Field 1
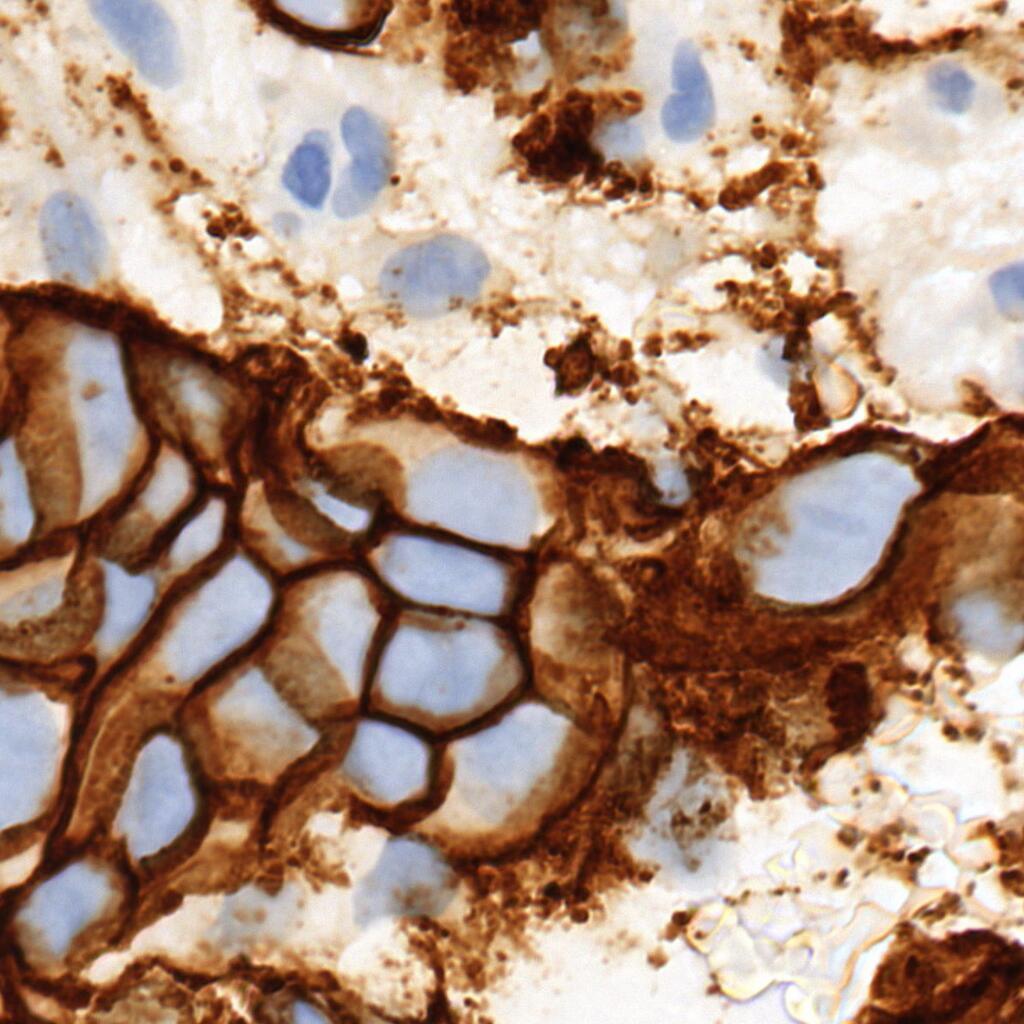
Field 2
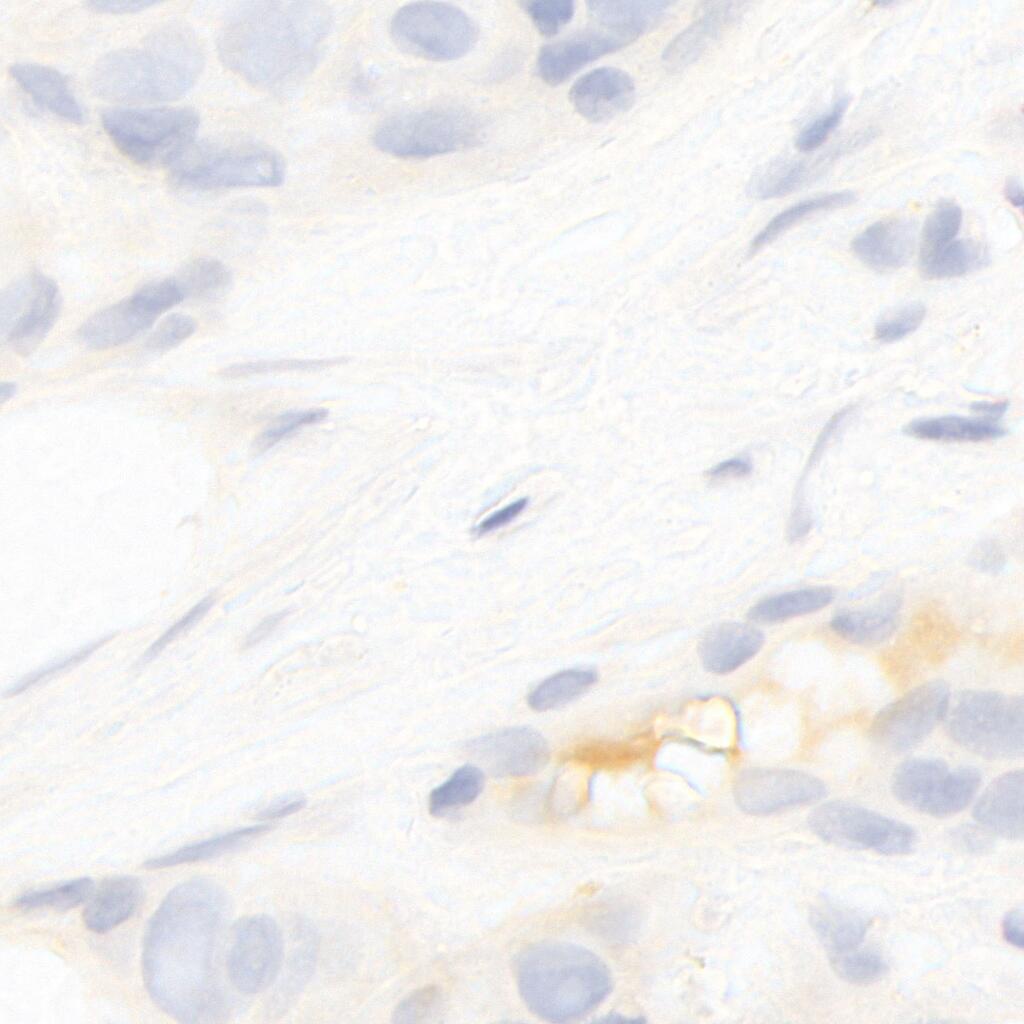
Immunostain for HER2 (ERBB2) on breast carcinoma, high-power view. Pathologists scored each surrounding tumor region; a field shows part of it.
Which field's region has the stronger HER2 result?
The region of Field 1 (3+) scores higher than the region of Field 2 (0).
Field 1: positive.
Field 2: negative.